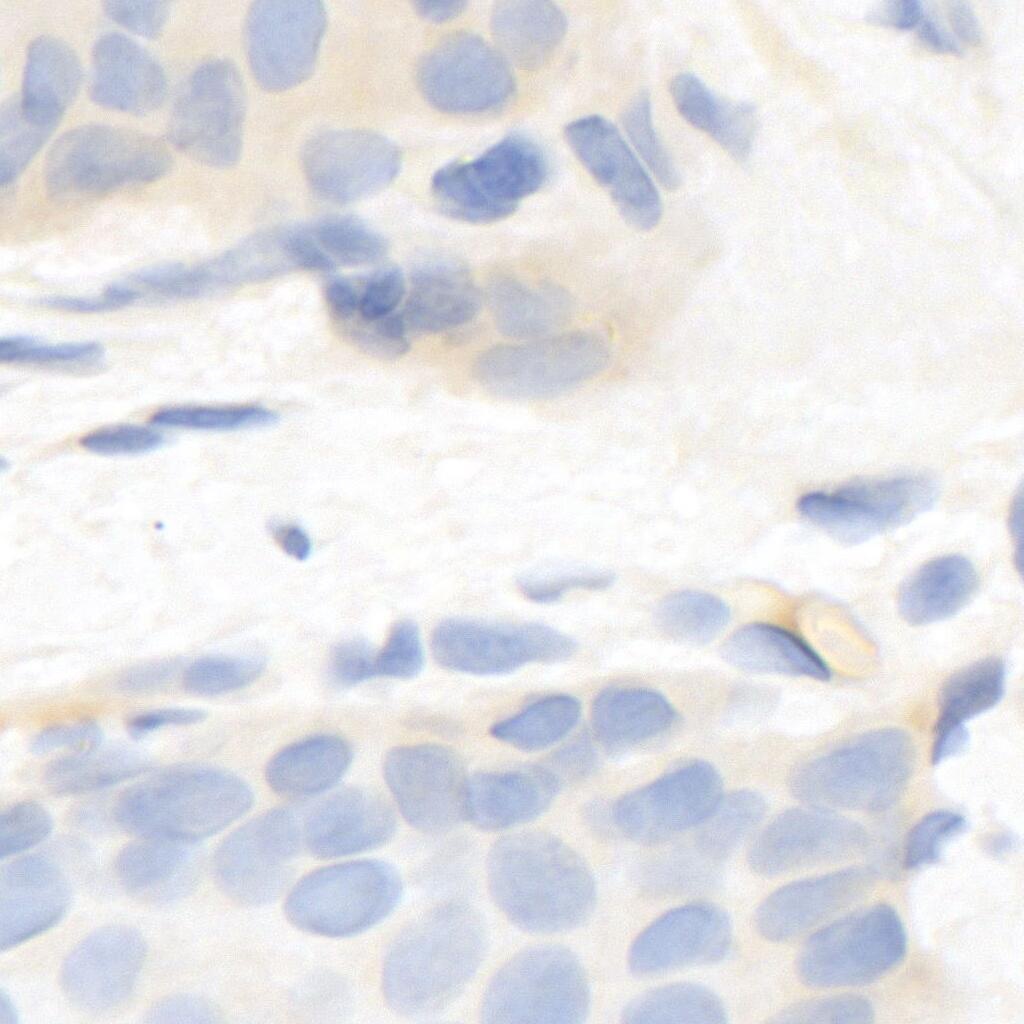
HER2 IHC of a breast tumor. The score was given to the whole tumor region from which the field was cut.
Region's HER2 IHC score: 0 (negative).